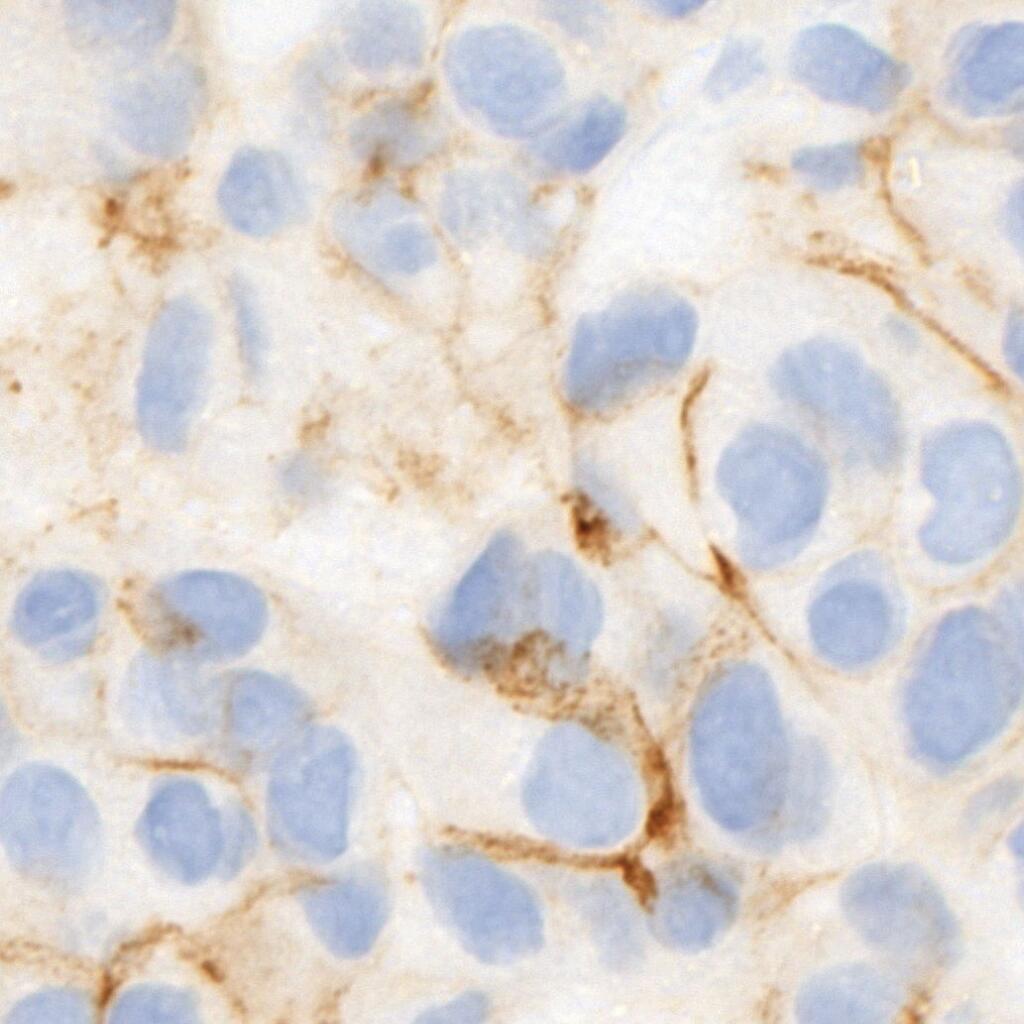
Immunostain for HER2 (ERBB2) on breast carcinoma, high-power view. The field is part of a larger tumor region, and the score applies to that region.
Region's HER2 IHC score: 1+
Interpretation: negative